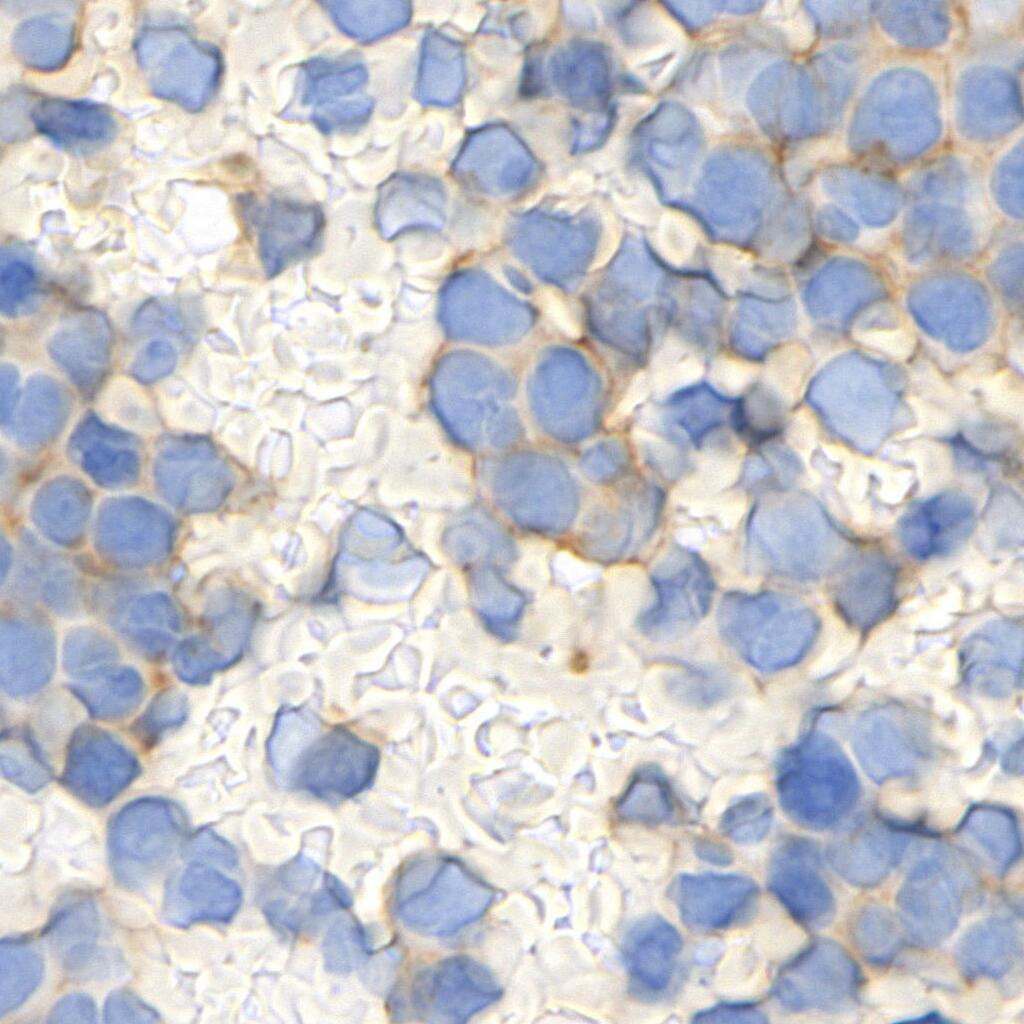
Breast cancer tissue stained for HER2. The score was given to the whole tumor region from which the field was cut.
IHC score of the tumor region: 1+
Interpretation: negative